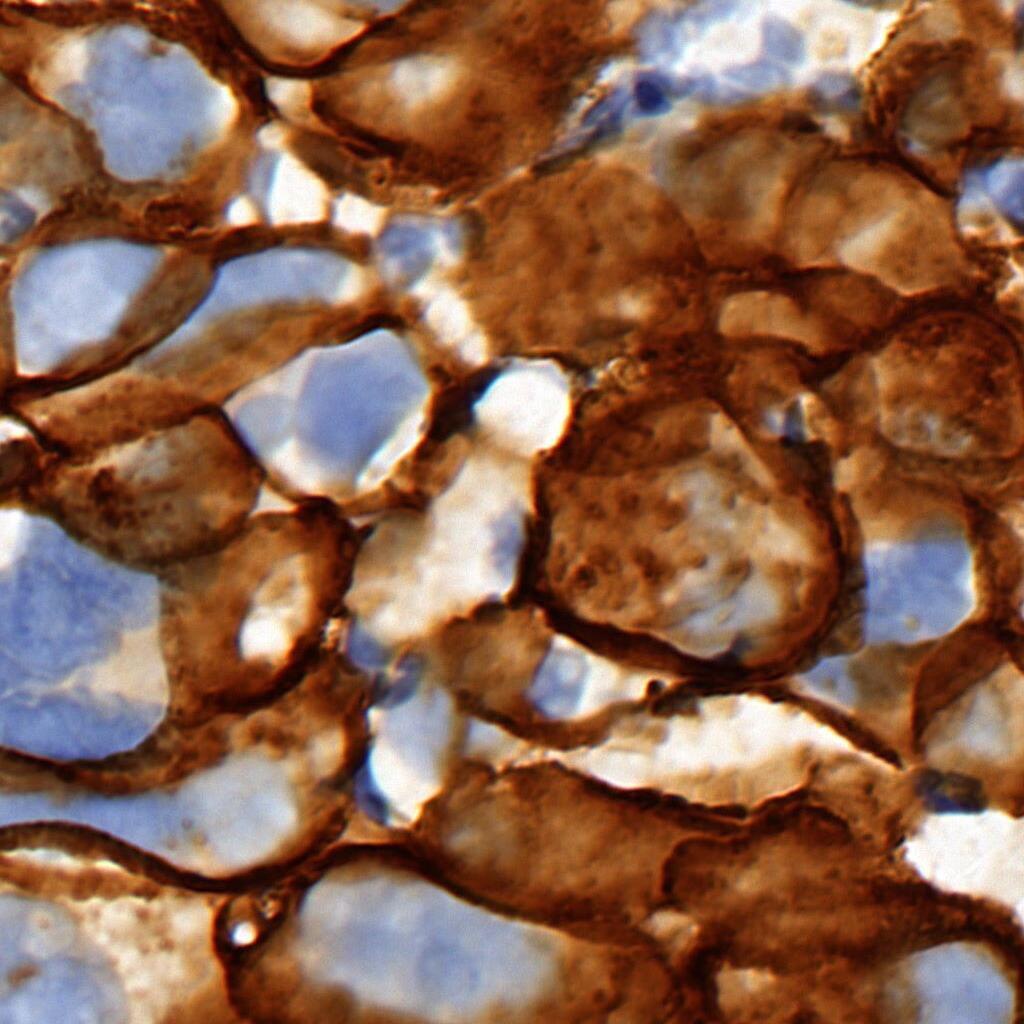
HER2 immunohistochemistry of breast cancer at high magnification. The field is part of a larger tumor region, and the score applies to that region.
Region's HER2 IHC score: 3+
Interpretation: positive